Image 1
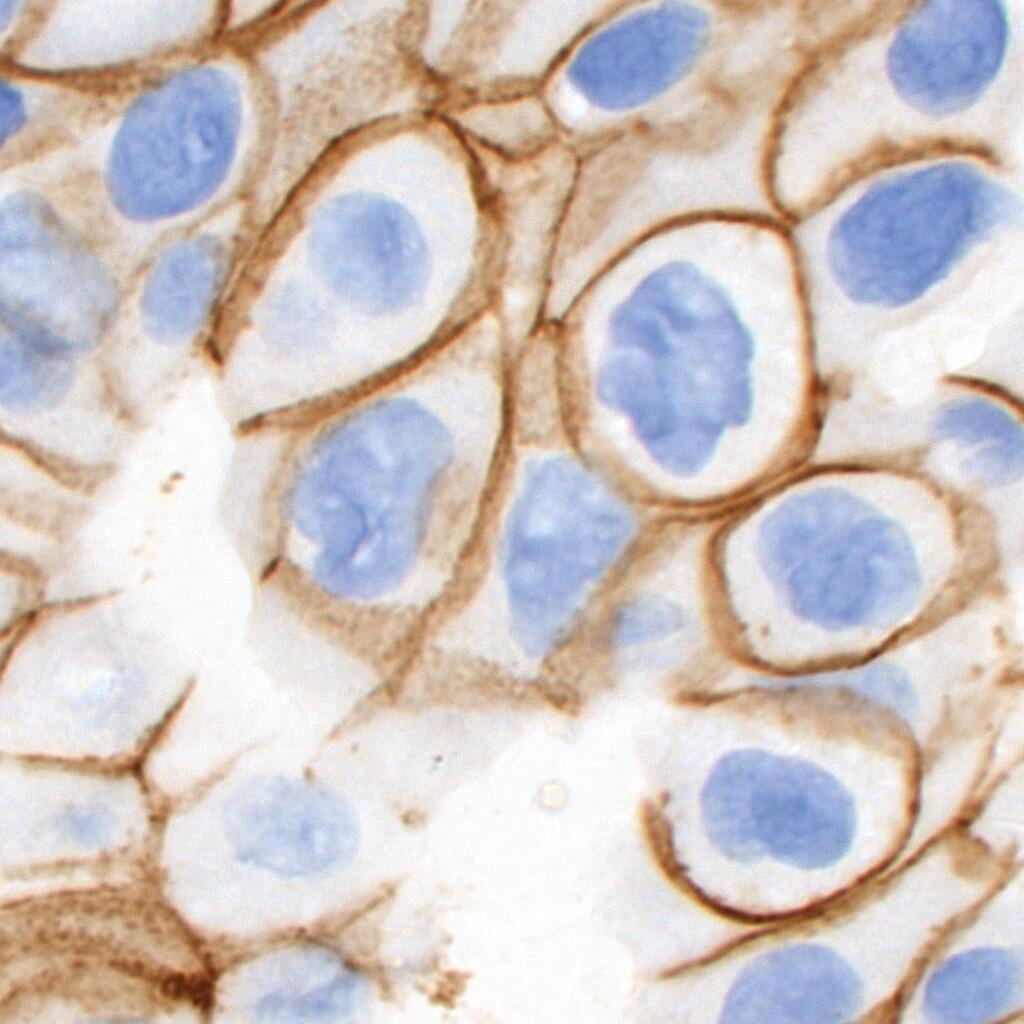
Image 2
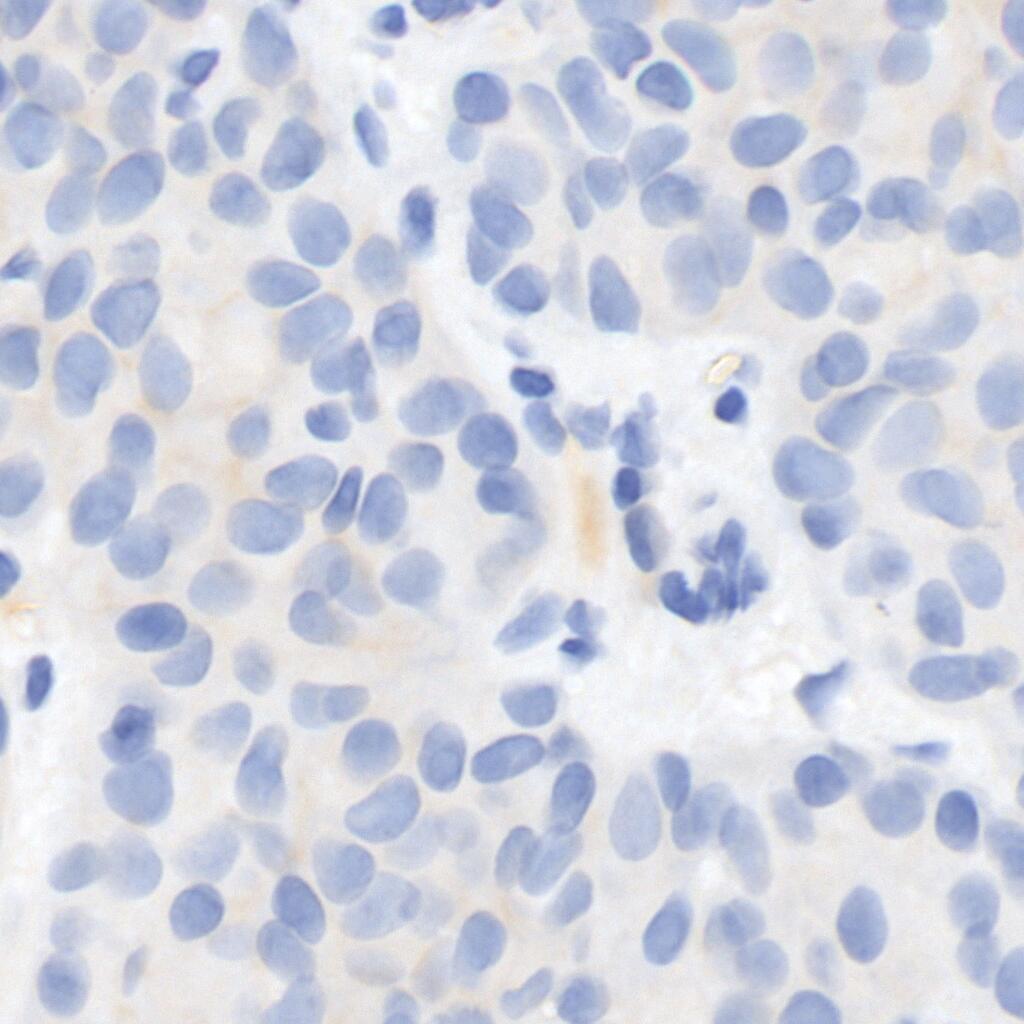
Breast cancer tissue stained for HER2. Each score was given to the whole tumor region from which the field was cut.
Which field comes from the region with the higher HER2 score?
The region of Image 1 (2+) scores higher than the region of Image 2 (0).
Image 1: equivocal.
Image 2: negative.